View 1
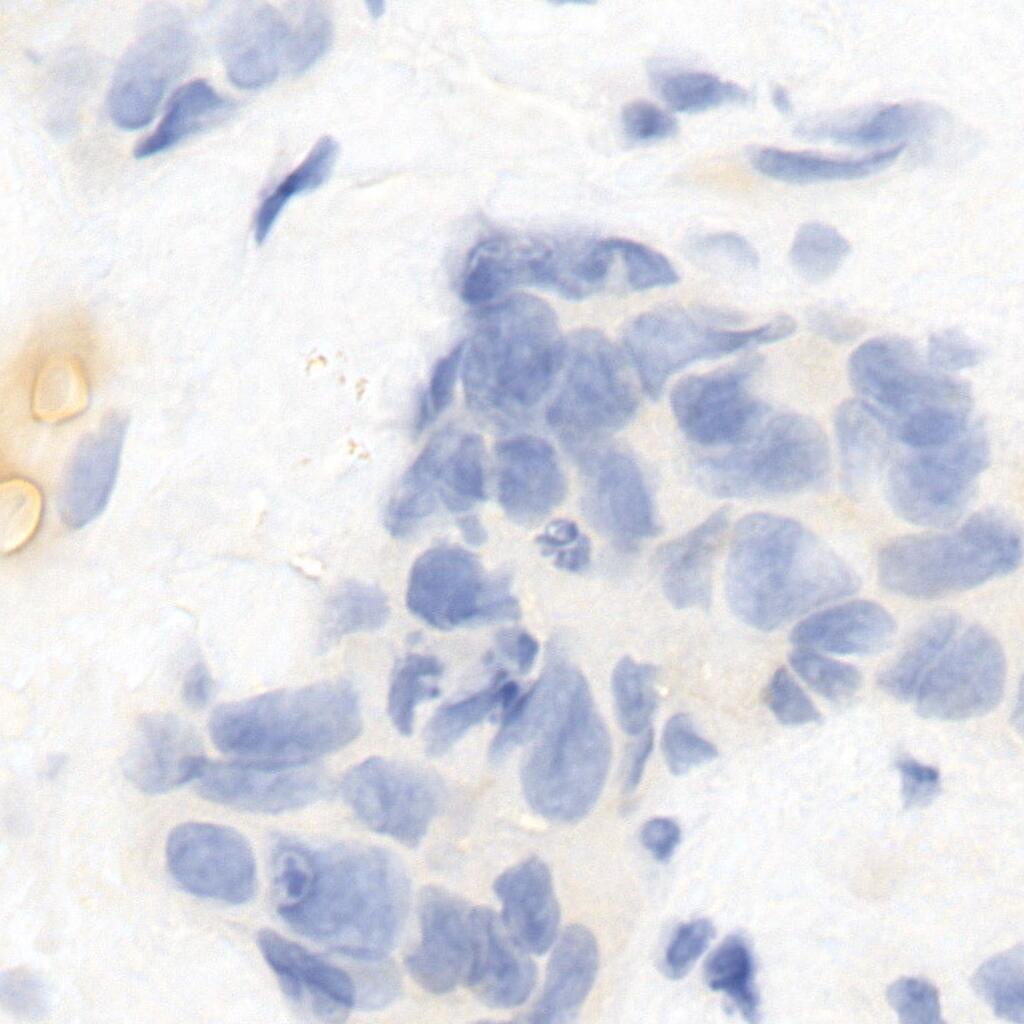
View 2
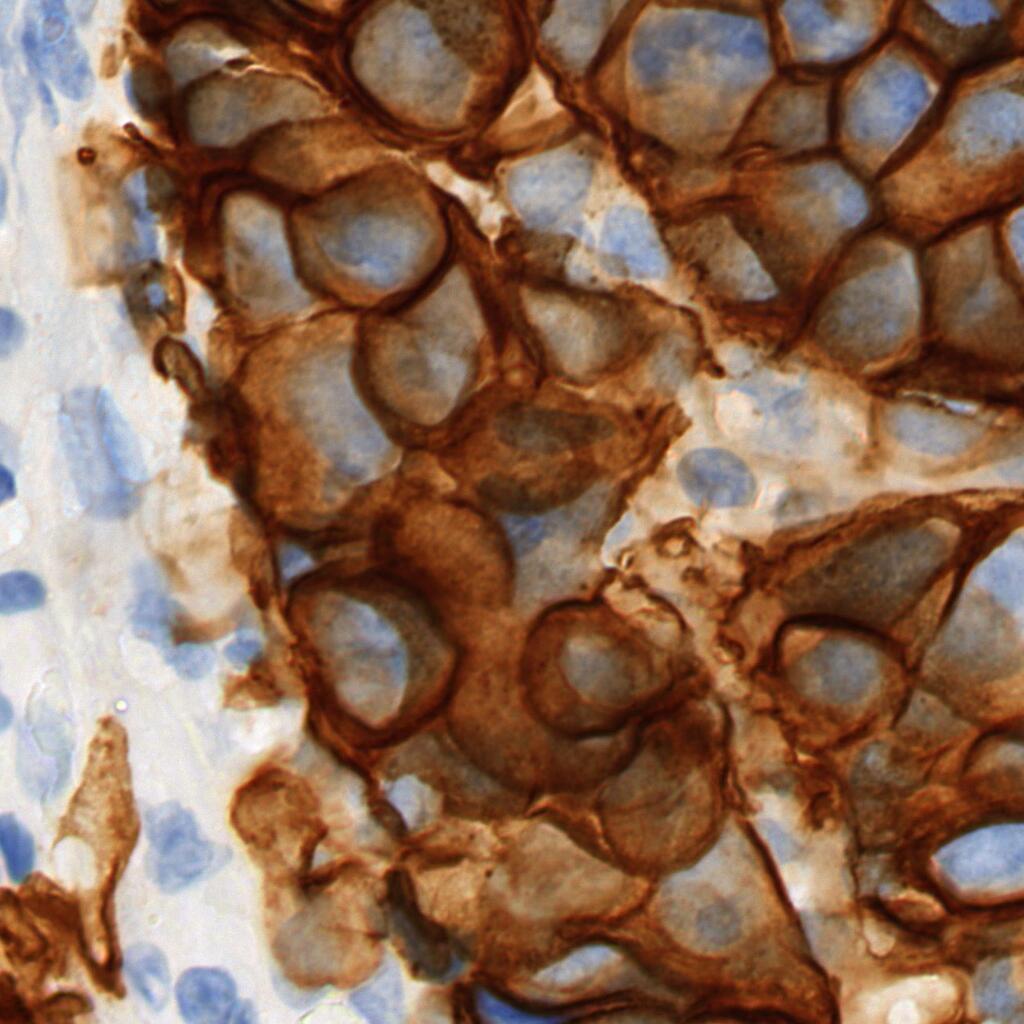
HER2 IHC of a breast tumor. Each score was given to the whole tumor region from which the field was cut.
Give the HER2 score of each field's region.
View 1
The region is negative for HER2 by immunohistochemistry (score 0).
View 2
The region scores 3+, which is positive.